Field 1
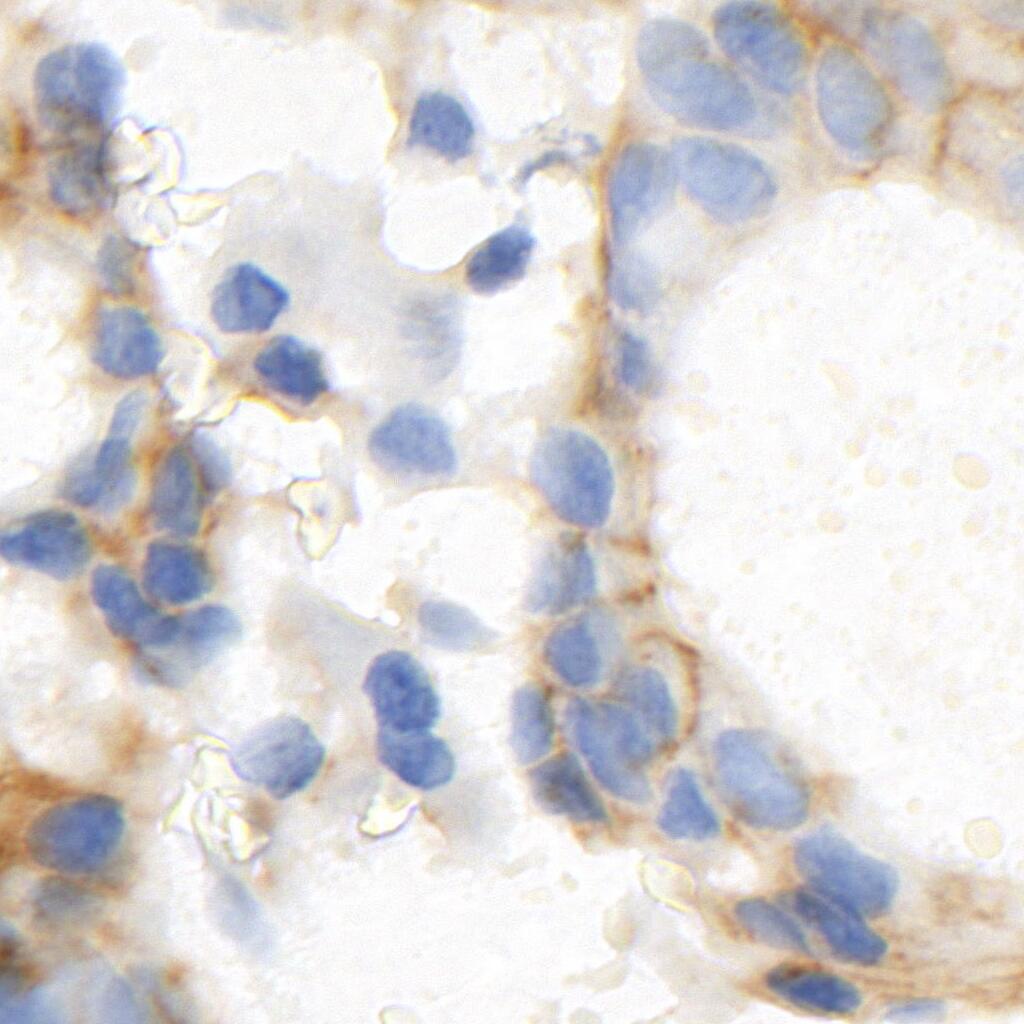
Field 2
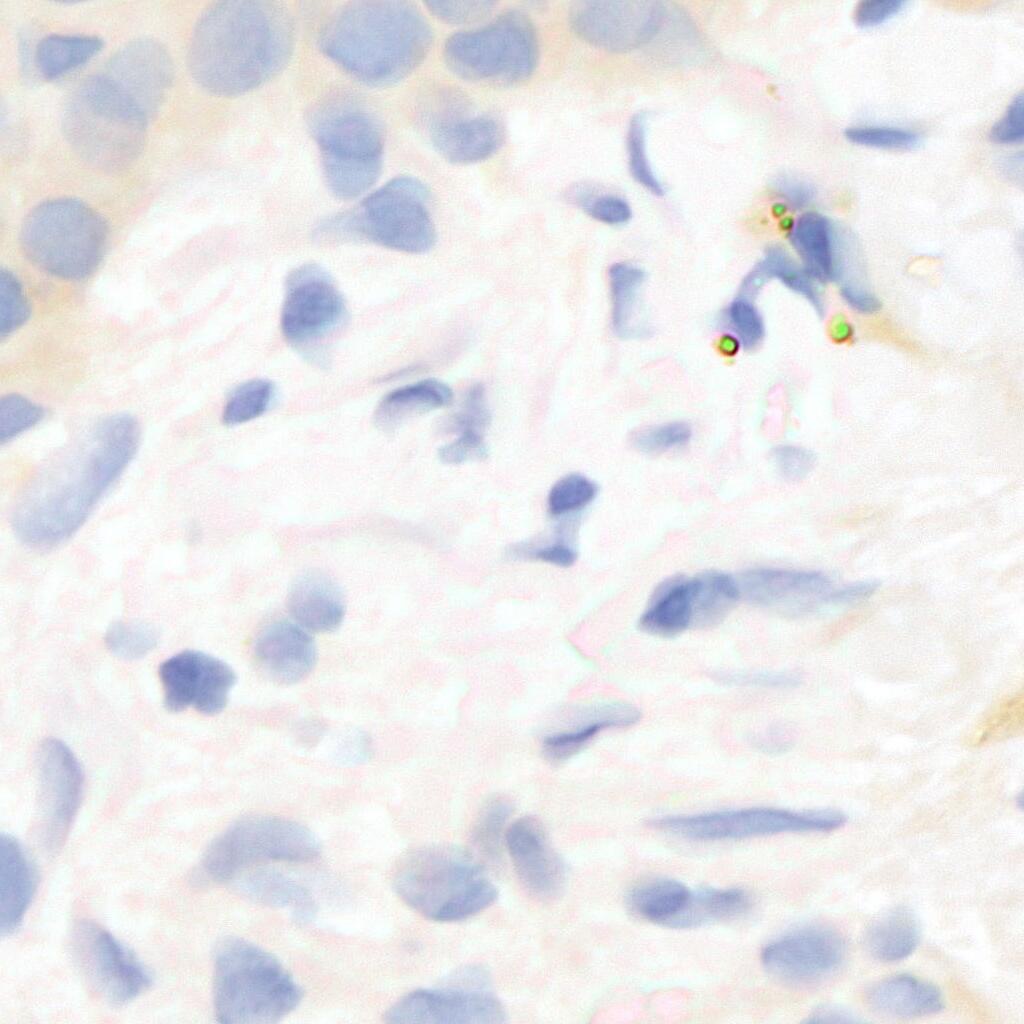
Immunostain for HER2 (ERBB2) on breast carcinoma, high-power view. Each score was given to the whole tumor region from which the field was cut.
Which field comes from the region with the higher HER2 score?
The region of Field 1 (1+) scores higher than the region of Field 2 (0).
Field 1: negative.
Field 2: negative.